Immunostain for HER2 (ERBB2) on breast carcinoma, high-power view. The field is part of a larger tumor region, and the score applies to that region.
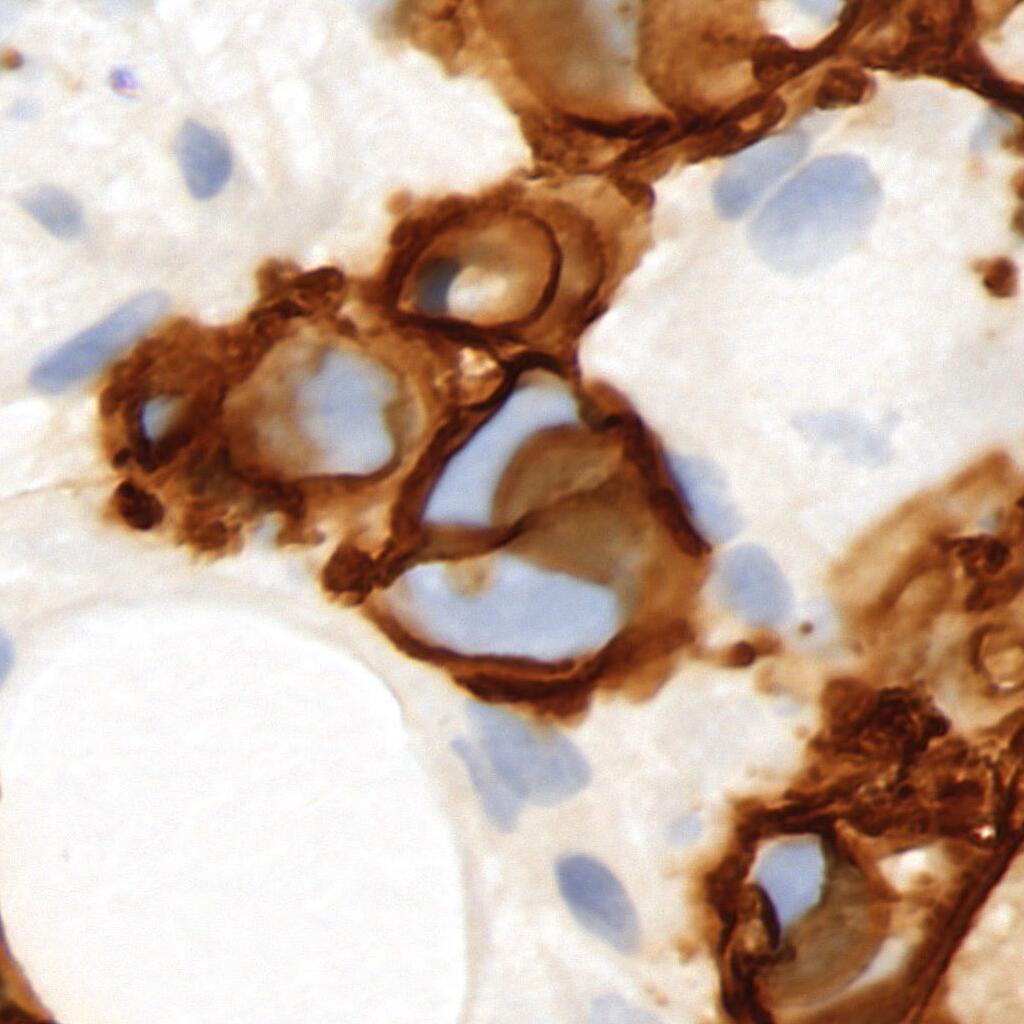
The region is positive for HER2 by immunohistochemistry (score 3+).